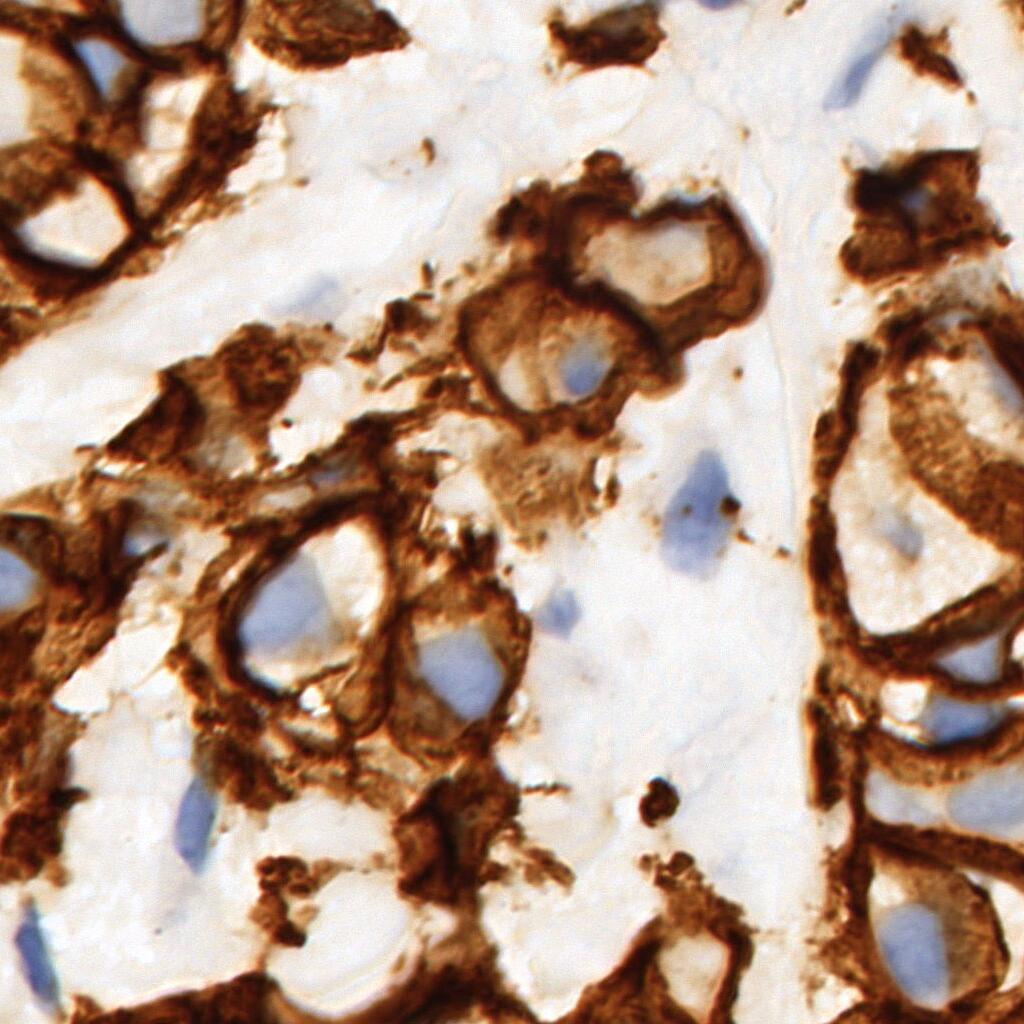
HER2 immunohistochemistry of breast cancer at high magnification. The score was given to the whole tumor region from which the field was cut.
HER2 score of the region: 3+ (positive). One field does not decide a patient's score, which is read over all tumor cells in the specimen.